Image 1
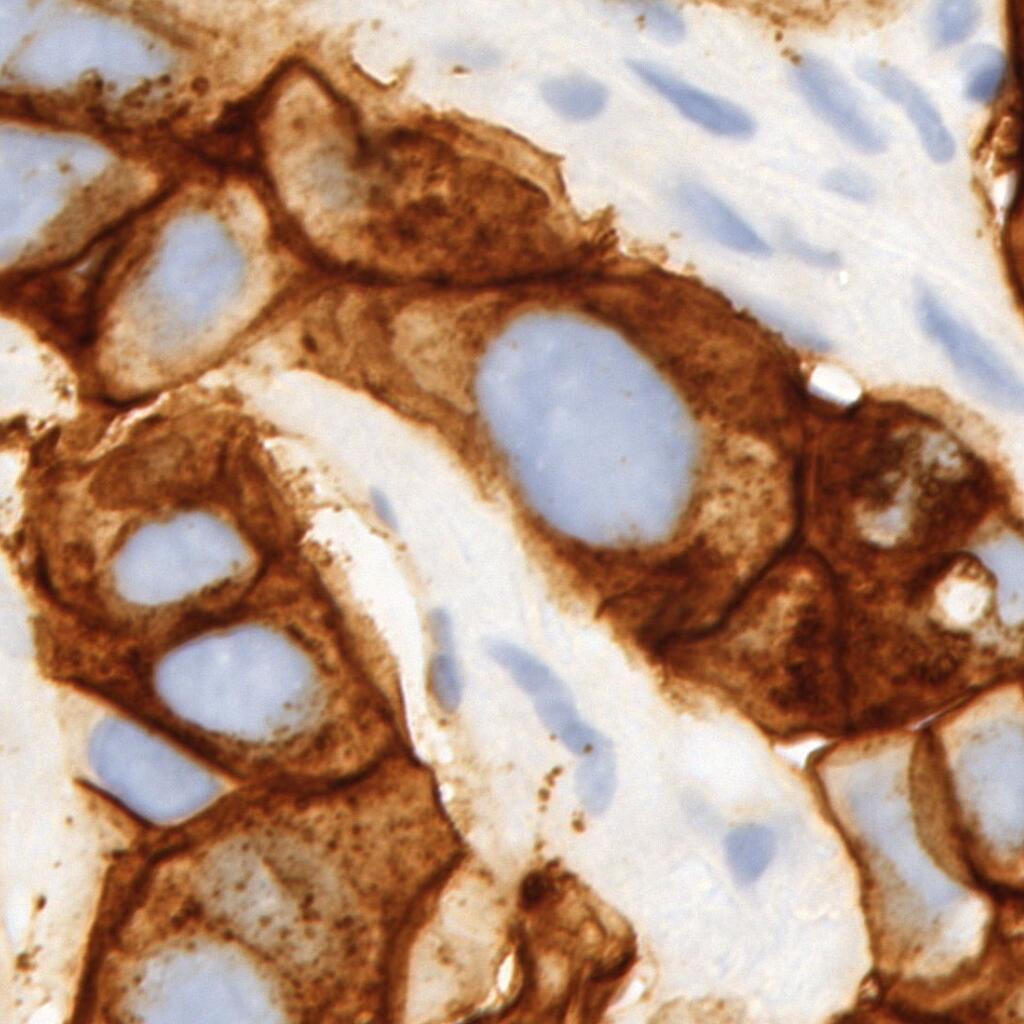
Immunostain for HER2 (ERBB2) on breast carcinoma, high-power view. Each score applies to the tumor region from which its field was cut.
{"region_her2_score": "3+", "interpretation": "positive"}
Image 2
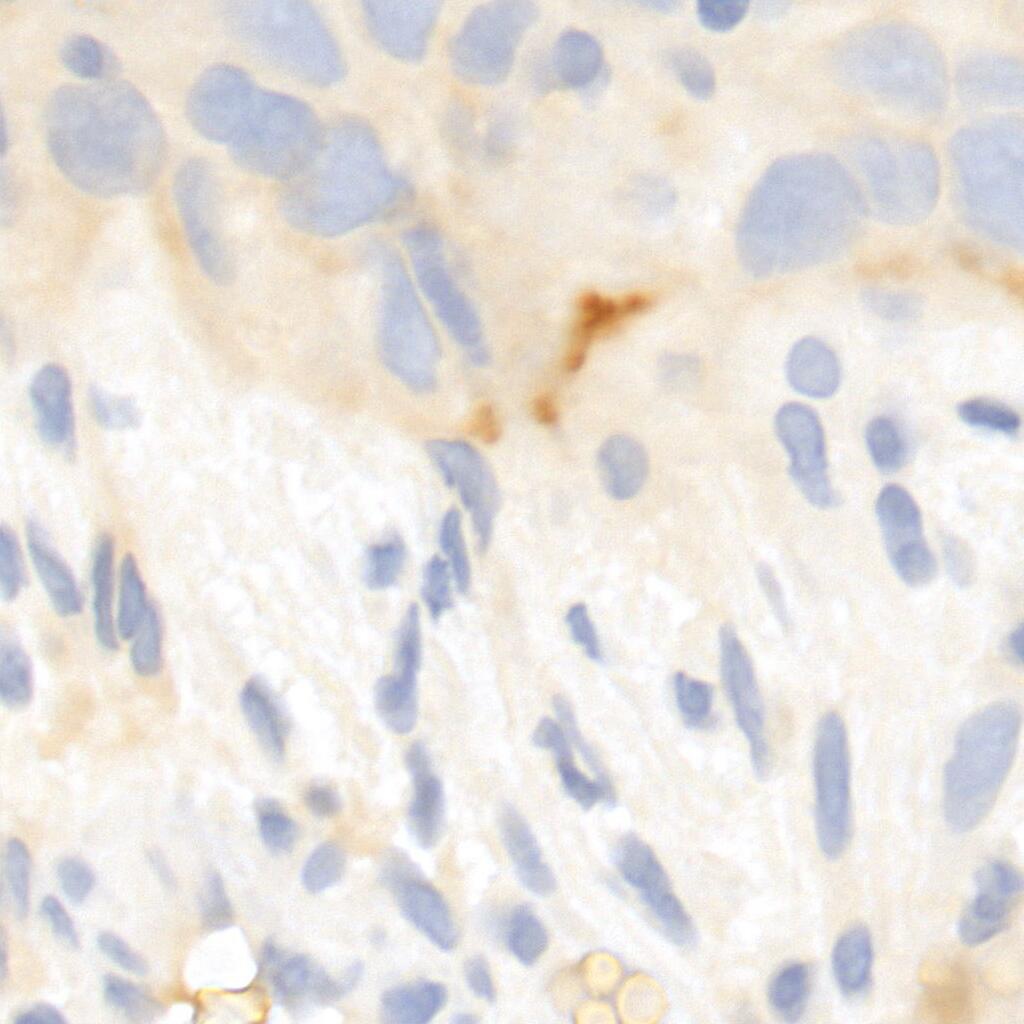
{"region_her2_score": "1+", "interpretation": "negative"}
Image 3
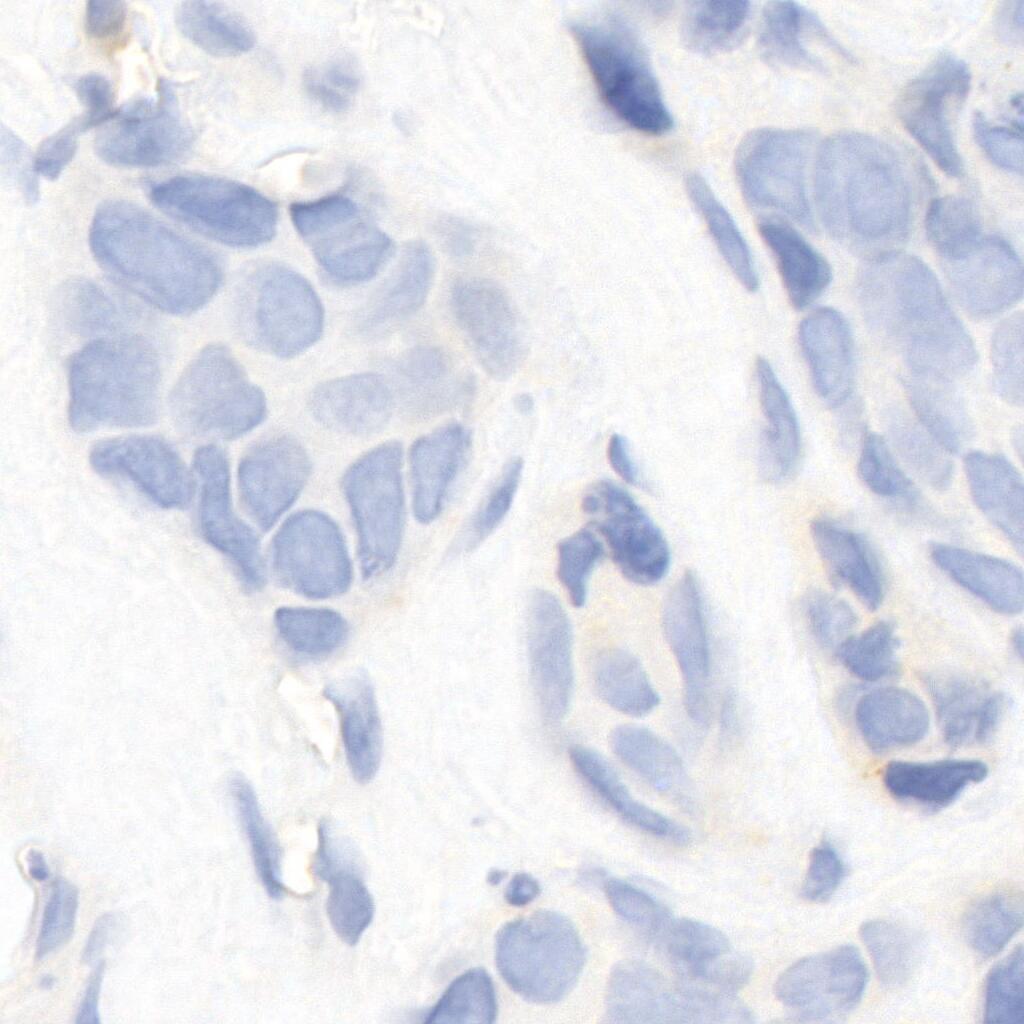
{"region_her2_ihc_score": "0", "interpretation": "negative"}